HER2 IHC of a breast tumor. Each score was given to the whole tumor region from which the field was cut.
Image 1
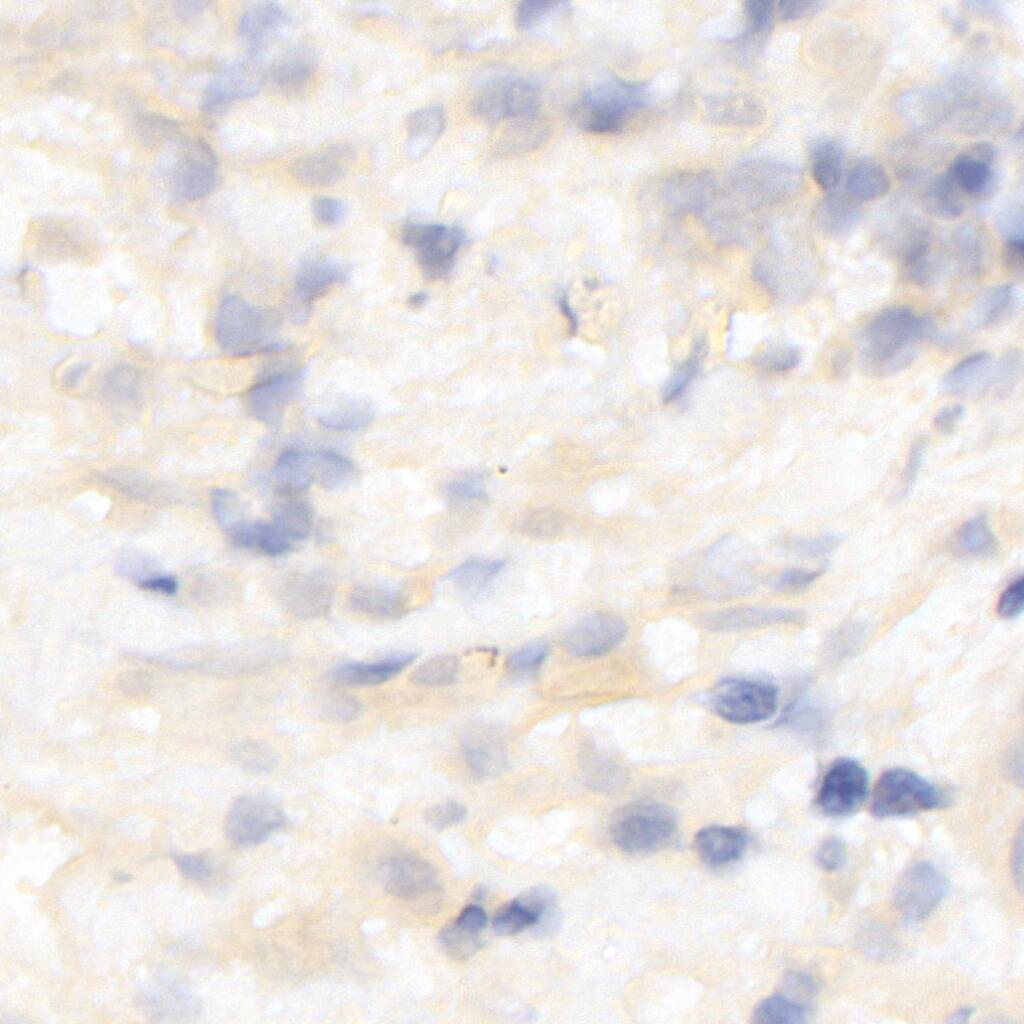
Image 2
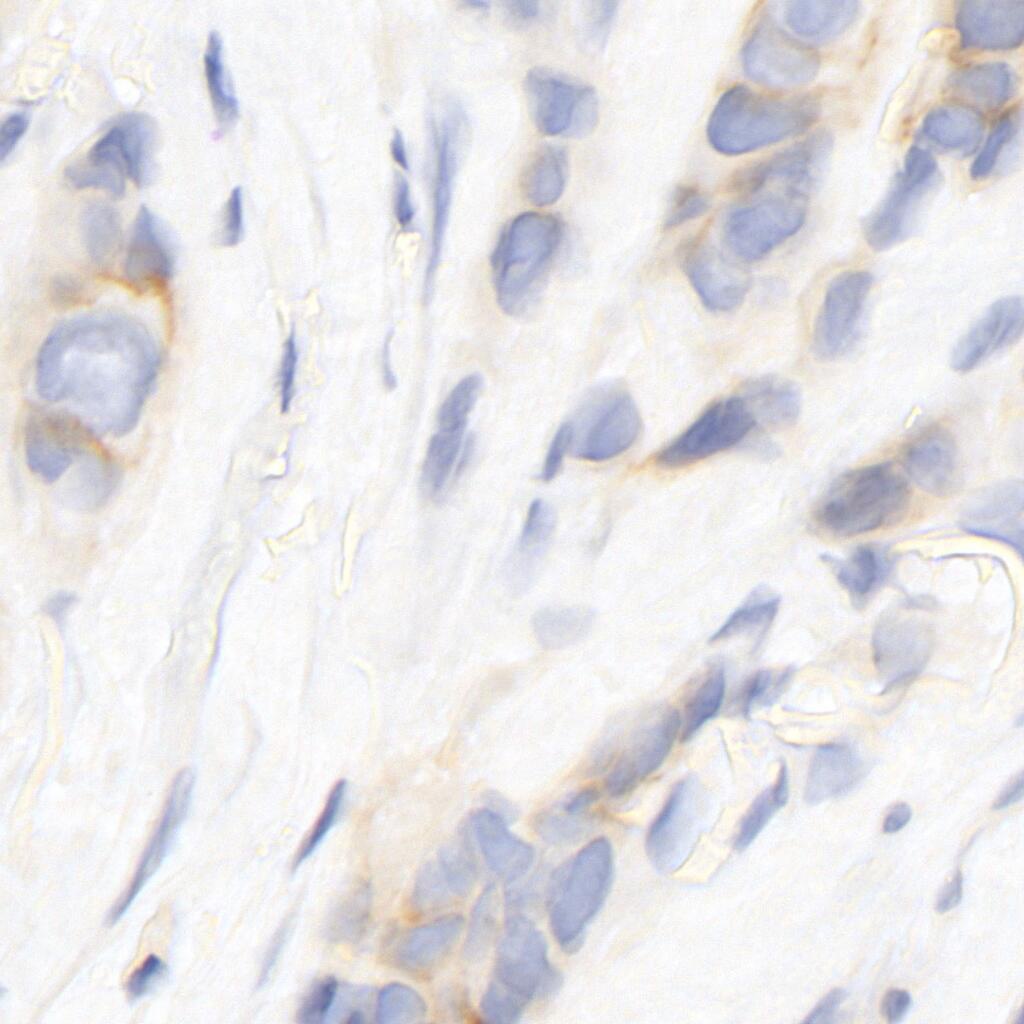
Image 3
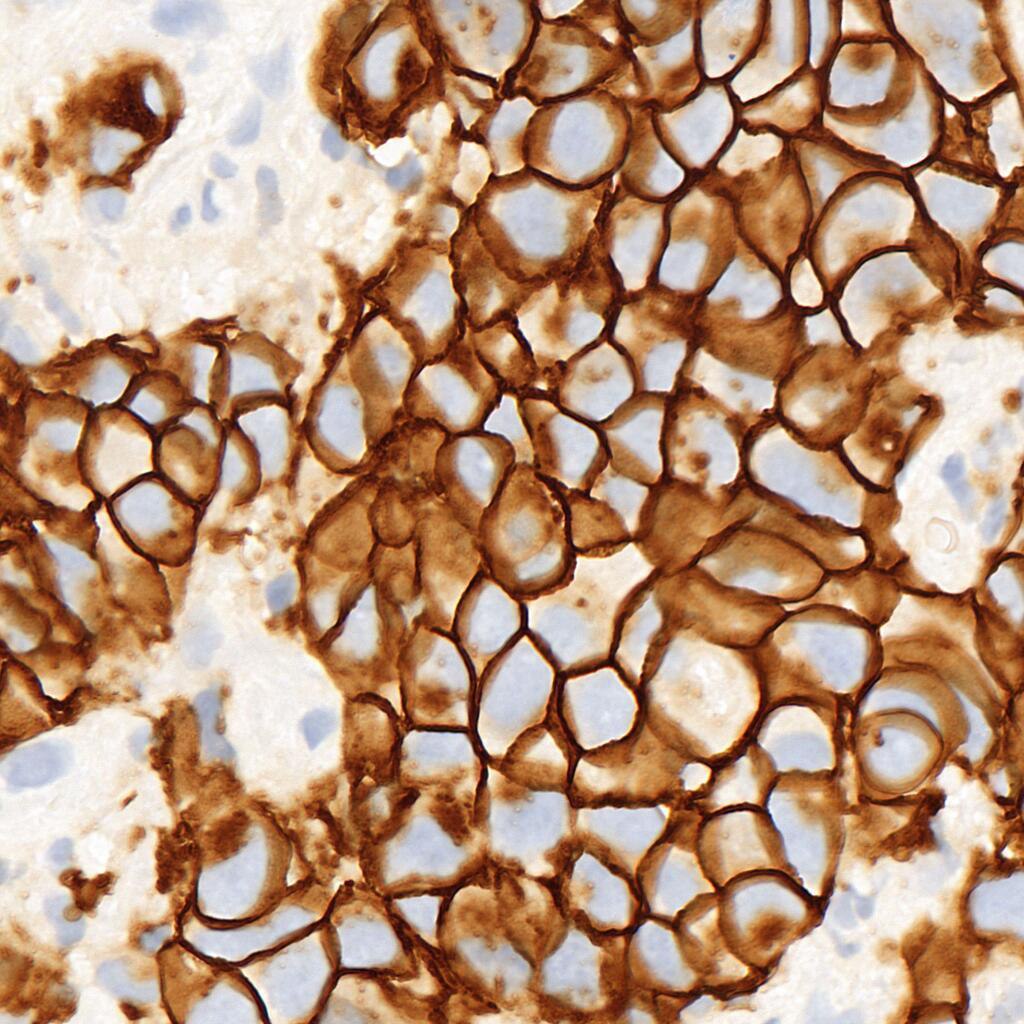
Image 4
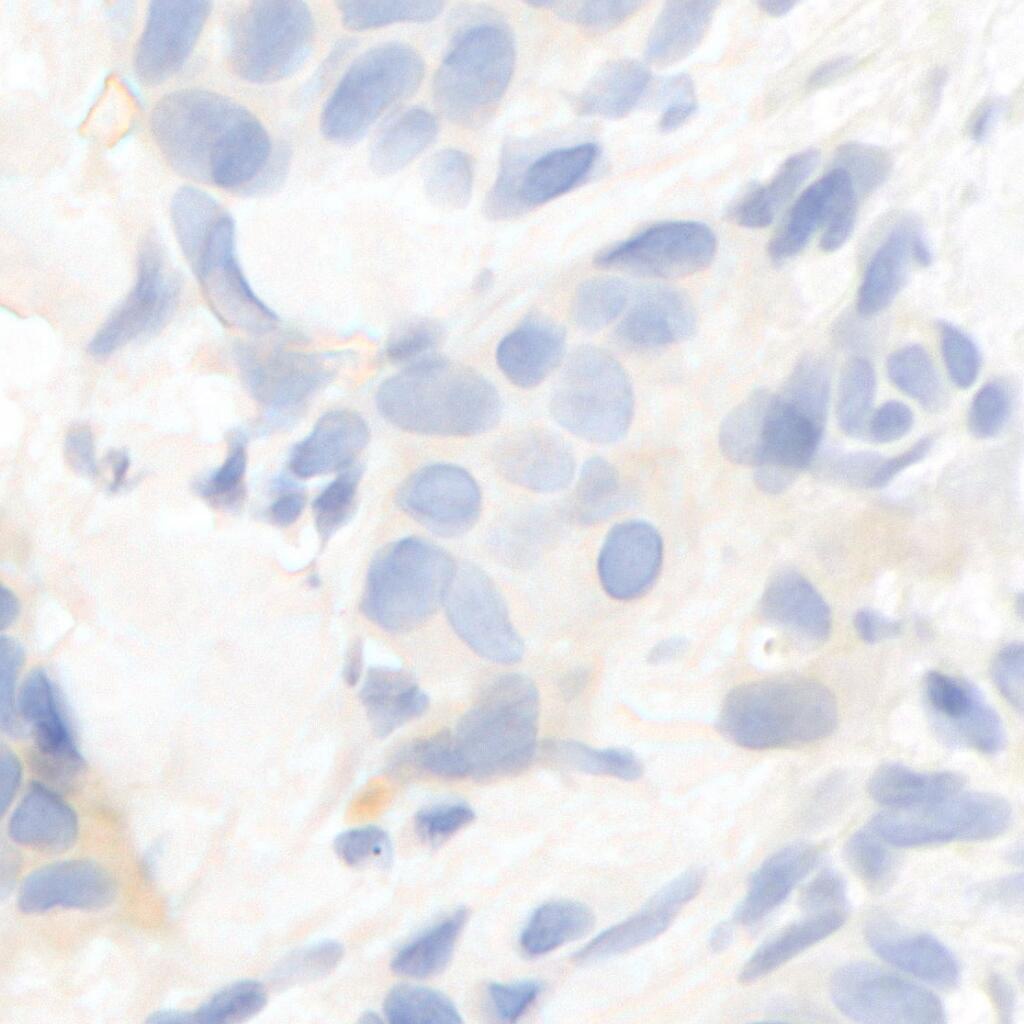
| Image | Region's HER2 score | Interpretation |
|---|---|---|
| 1 | 0 | negative |
| 2 | 1+ | negative |
| 3 | 3+ | positive |
| 4 | 0 | negative |